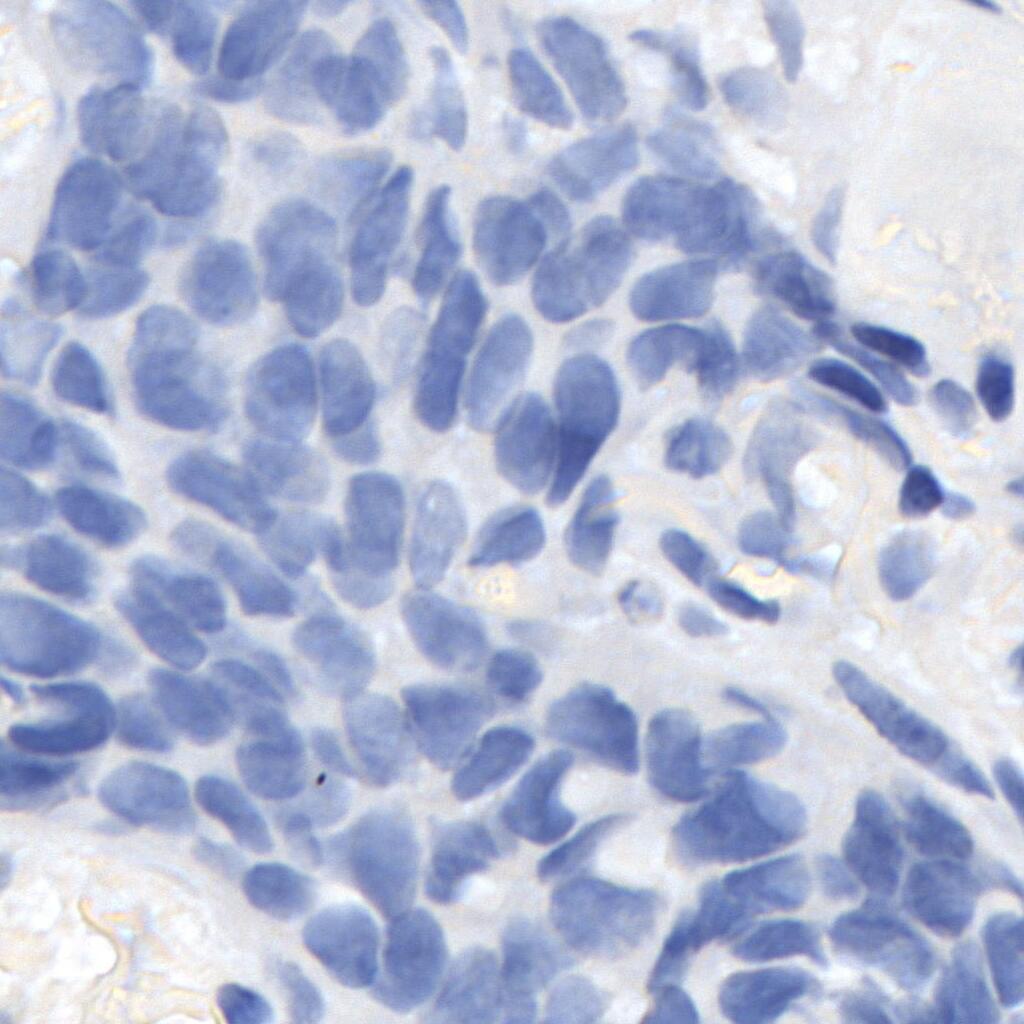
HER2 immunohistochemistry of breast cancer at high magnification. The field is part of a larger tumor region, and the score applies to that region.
IHC score of the tumor region: 0, negative. A patient's HER2 score is read over the whole tumor, not one field.